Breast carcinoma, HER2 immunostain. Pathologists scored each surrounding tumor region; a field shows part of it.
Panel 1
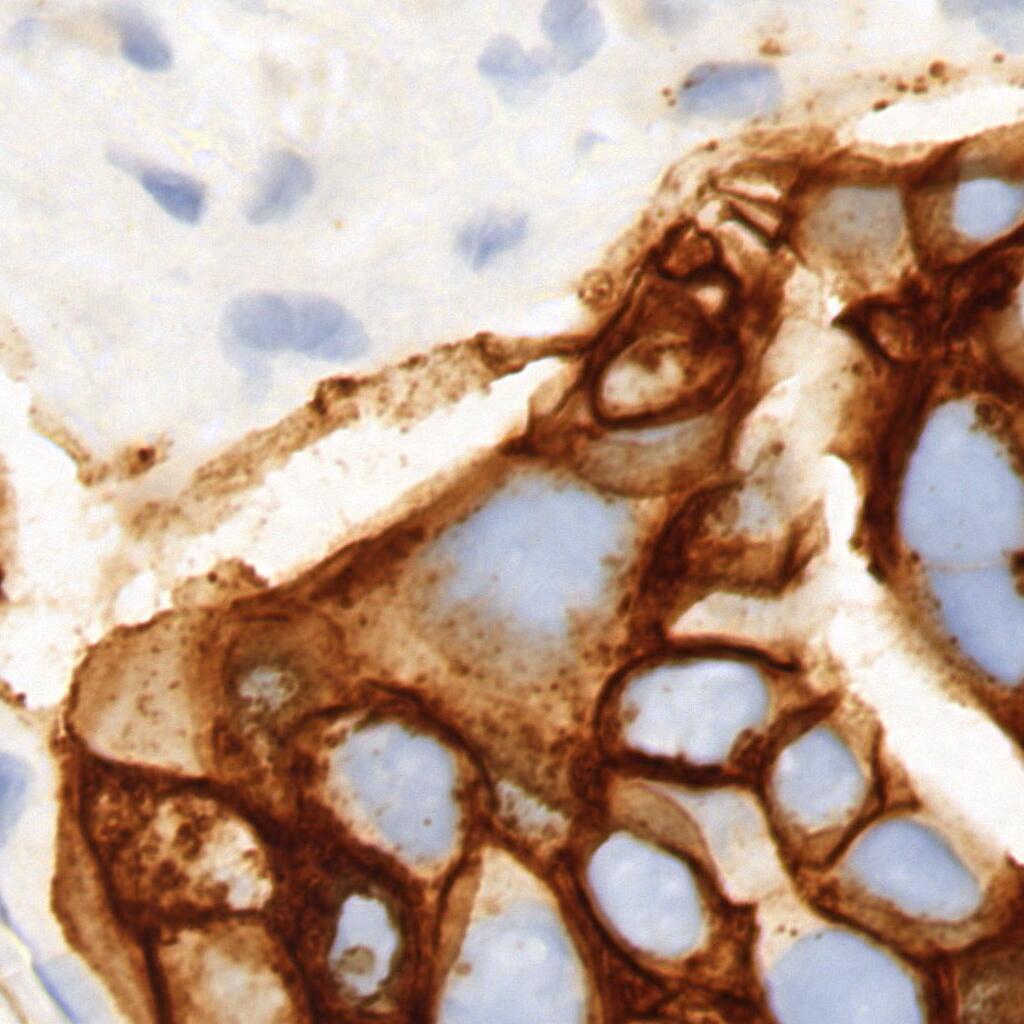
IHC score of the tumor region: 3+, positive. This score means strong, complete circumferential membrane staining in more than 10% of tumor cells.
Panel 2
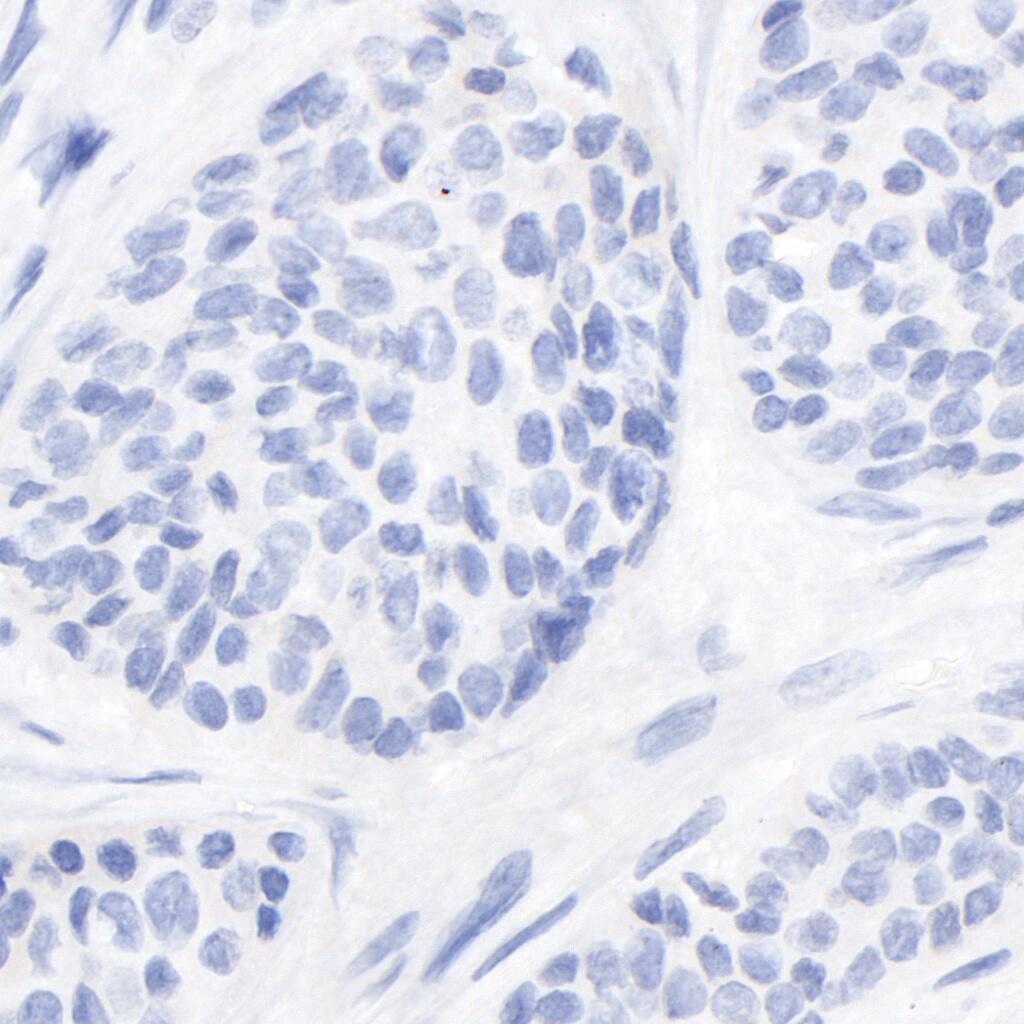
Region's HER2 IHC score: 0, negative.
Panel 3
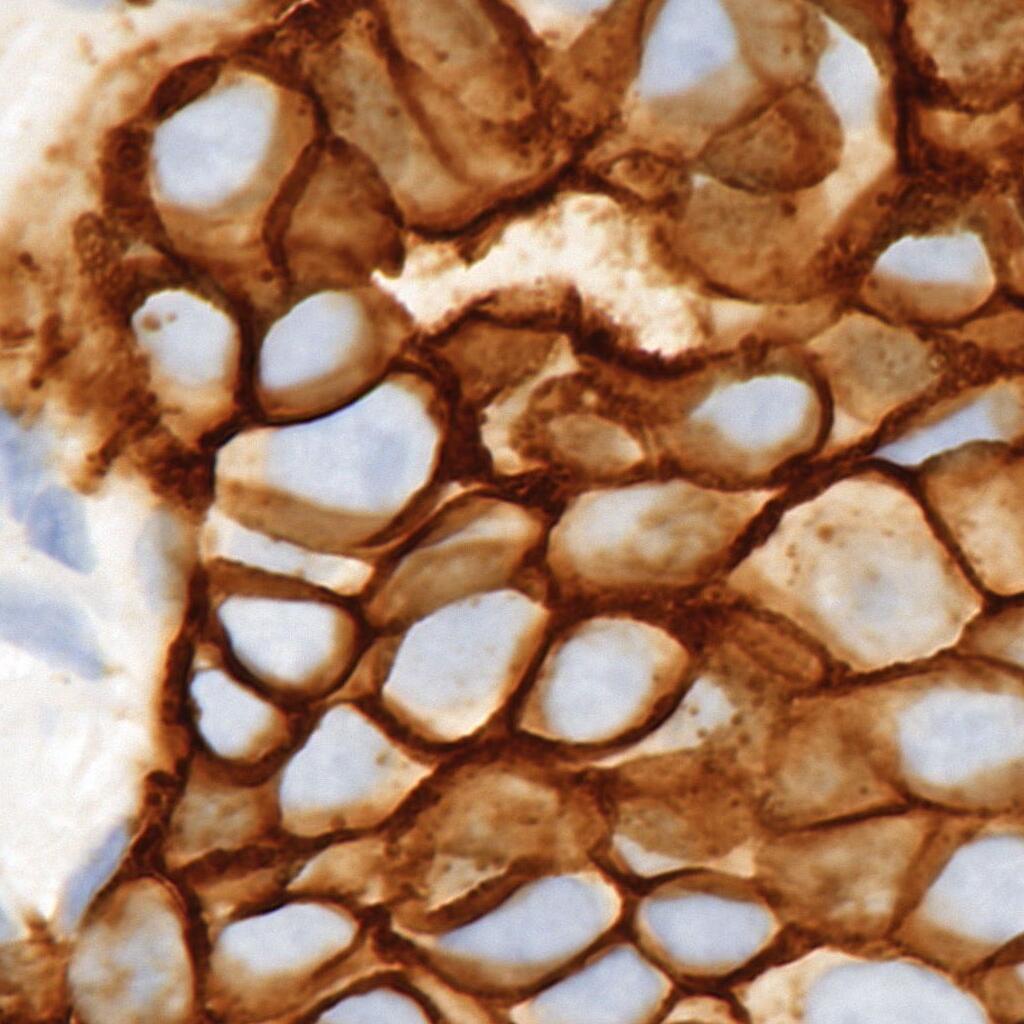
HER2 score of the region: 3+, positive. This score means strong, complete circumferential membrane staining in more than 10% of tumor cells.
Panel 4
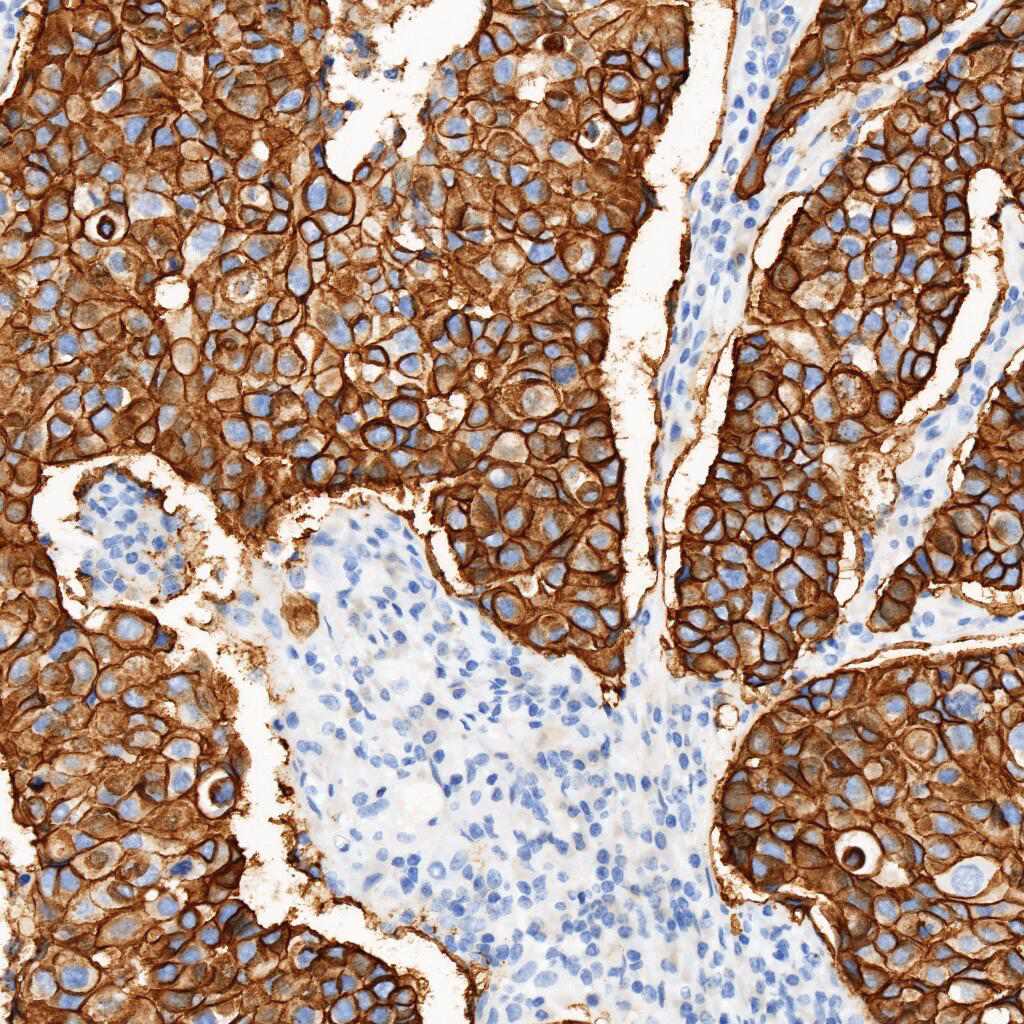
HER2 score of the region: 3+, positive.